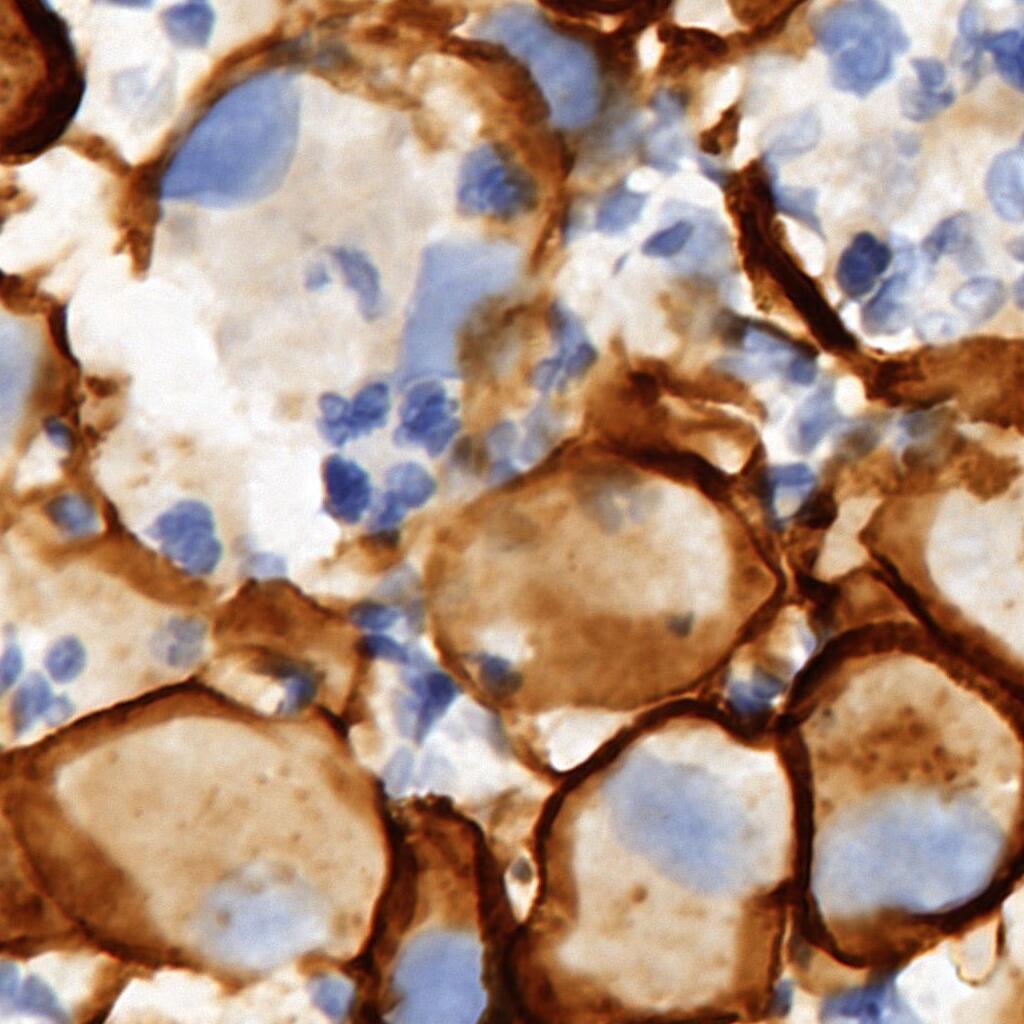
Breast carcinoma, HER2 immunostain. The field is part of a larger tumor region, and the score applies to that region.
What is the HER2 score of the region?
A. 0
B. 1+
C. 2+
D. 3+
D. 3+